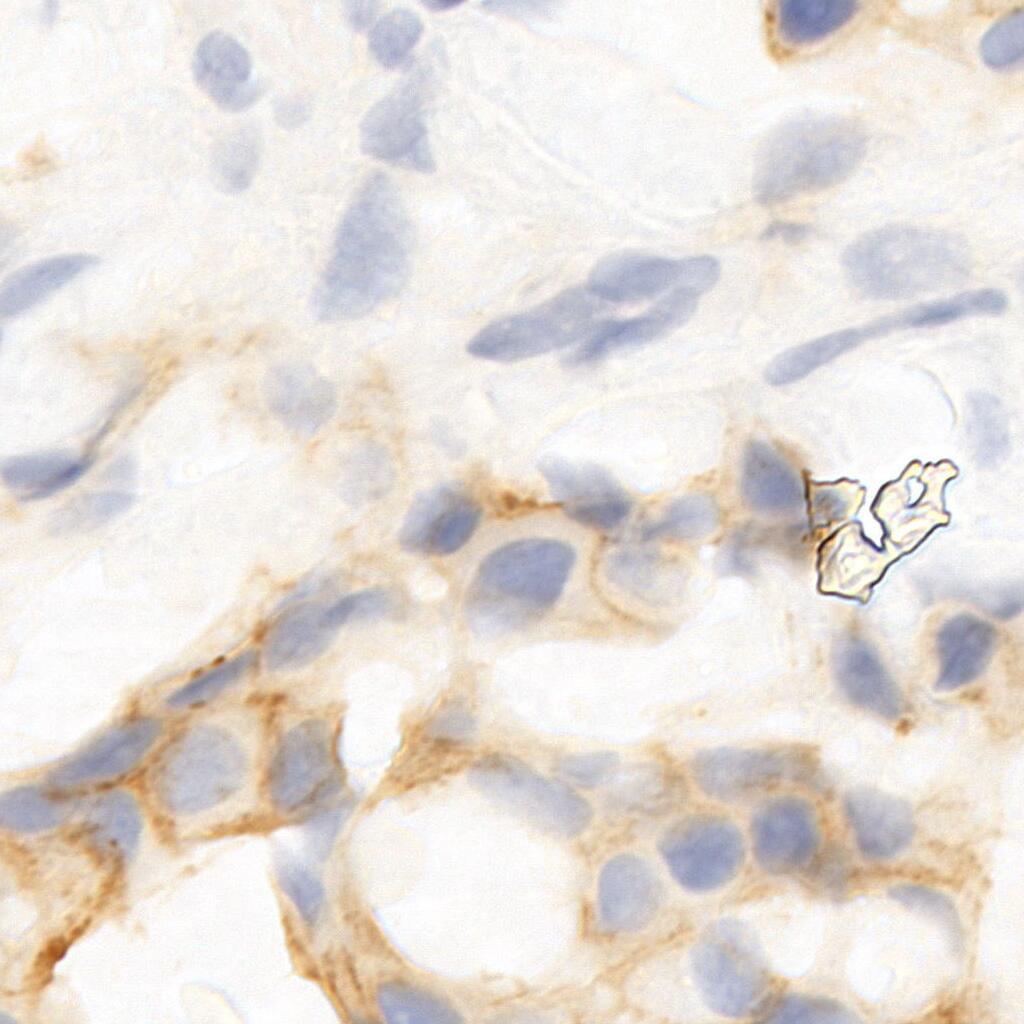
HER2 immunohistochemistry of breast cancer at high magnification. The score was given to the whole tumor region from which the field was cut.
The region scores 1+, which is negative.